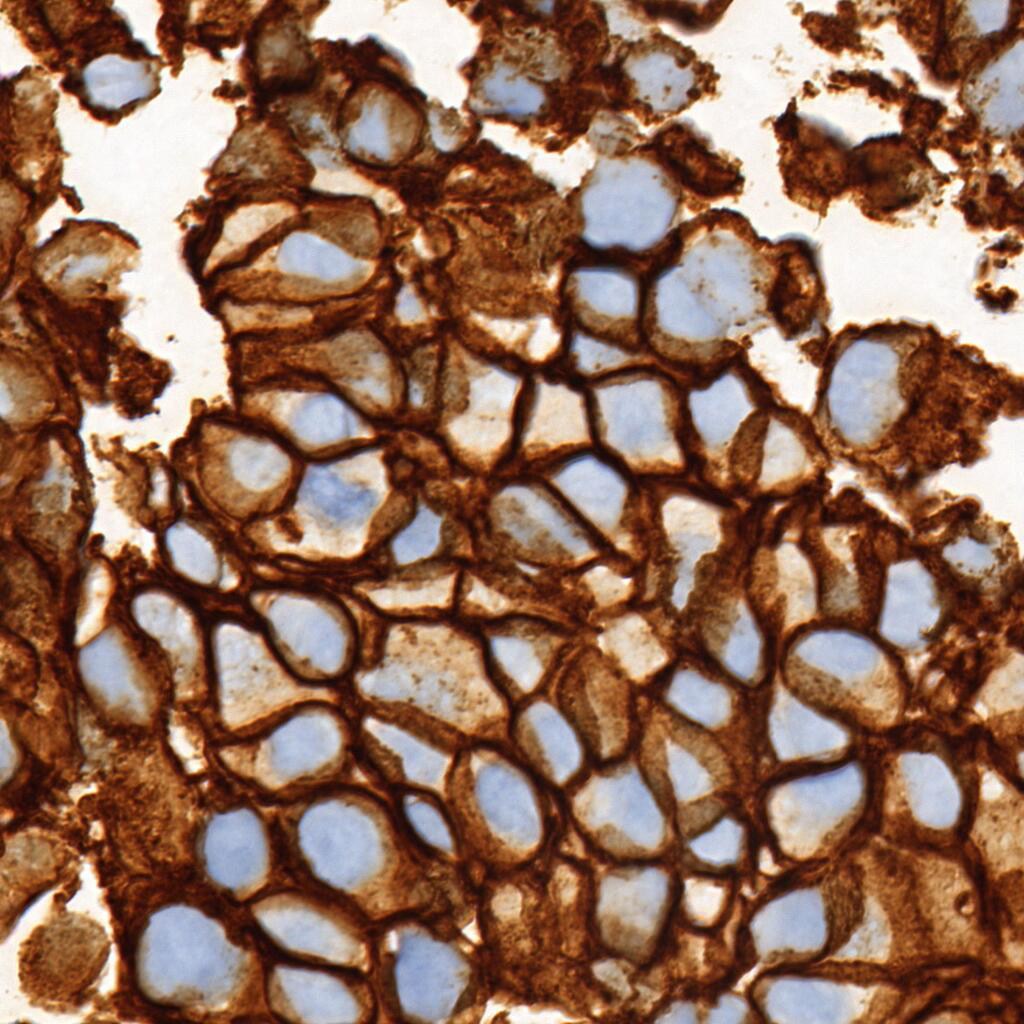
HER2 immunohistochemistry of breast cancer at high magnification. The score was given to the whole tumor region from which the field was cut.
The region is positive for HER2 by immunohistochemistry (score 3+).